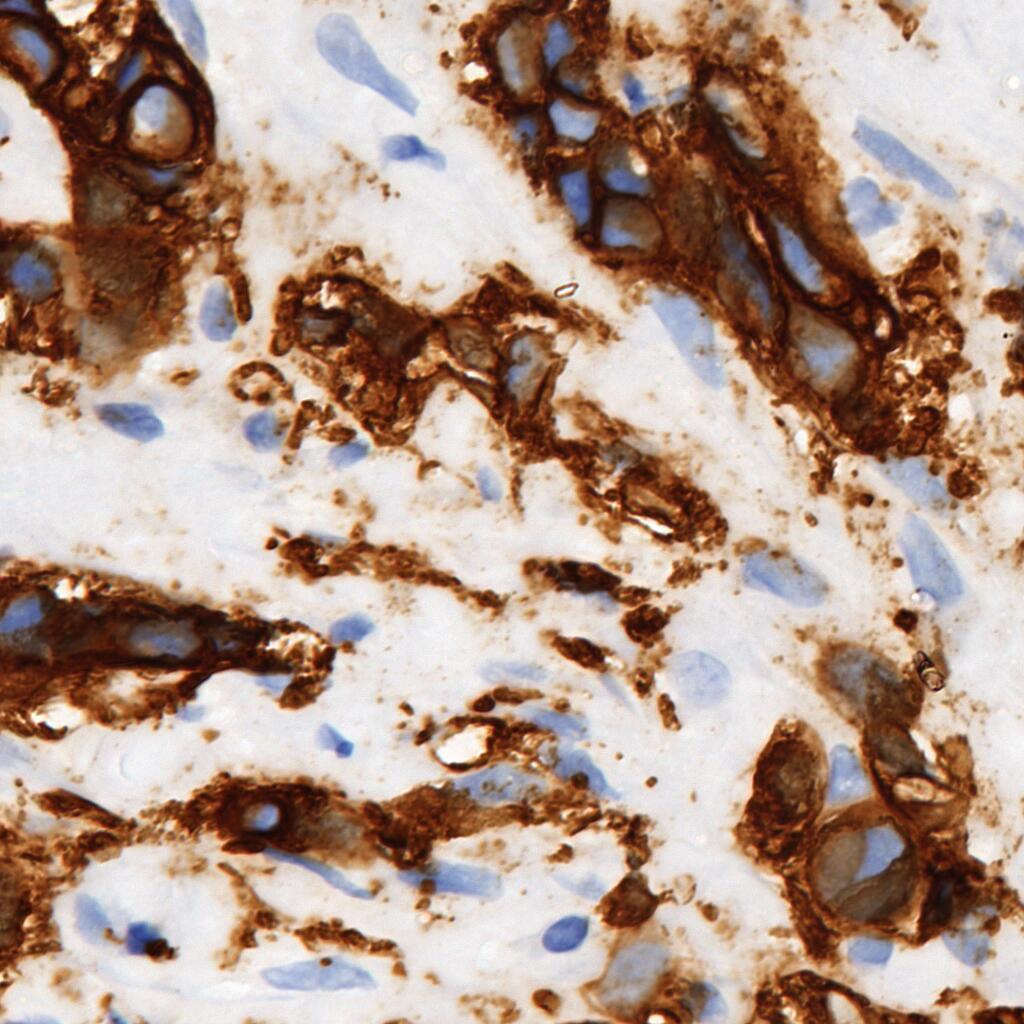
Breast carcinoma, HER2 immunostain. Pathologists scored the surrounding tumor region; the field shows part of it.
{"region_her2_ihc_score": "3+", "interpretation": "positive"}